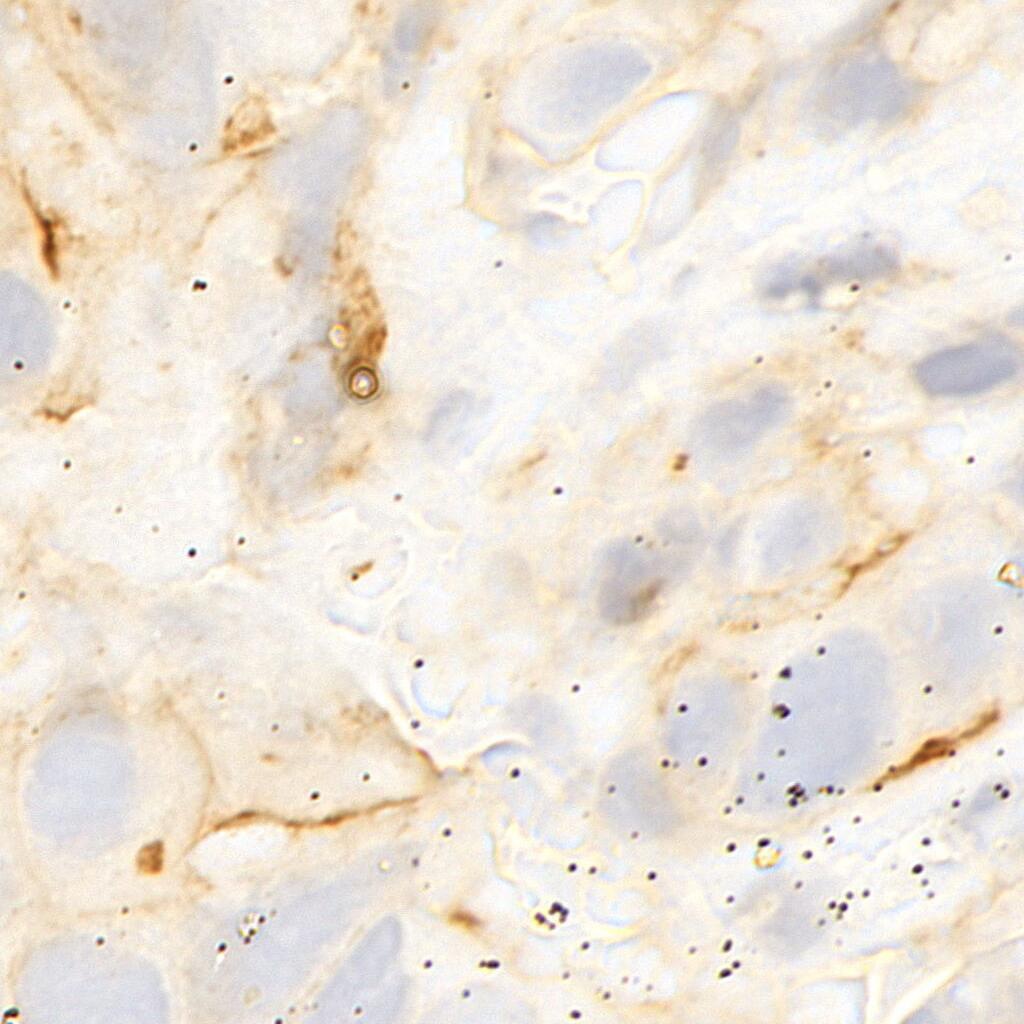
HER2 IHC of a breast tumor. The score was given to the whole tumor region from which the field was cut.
HER2 score of the region: 1+ (negative). One field does not decide a patient's score, which is read over all tumor cells in the specimen.